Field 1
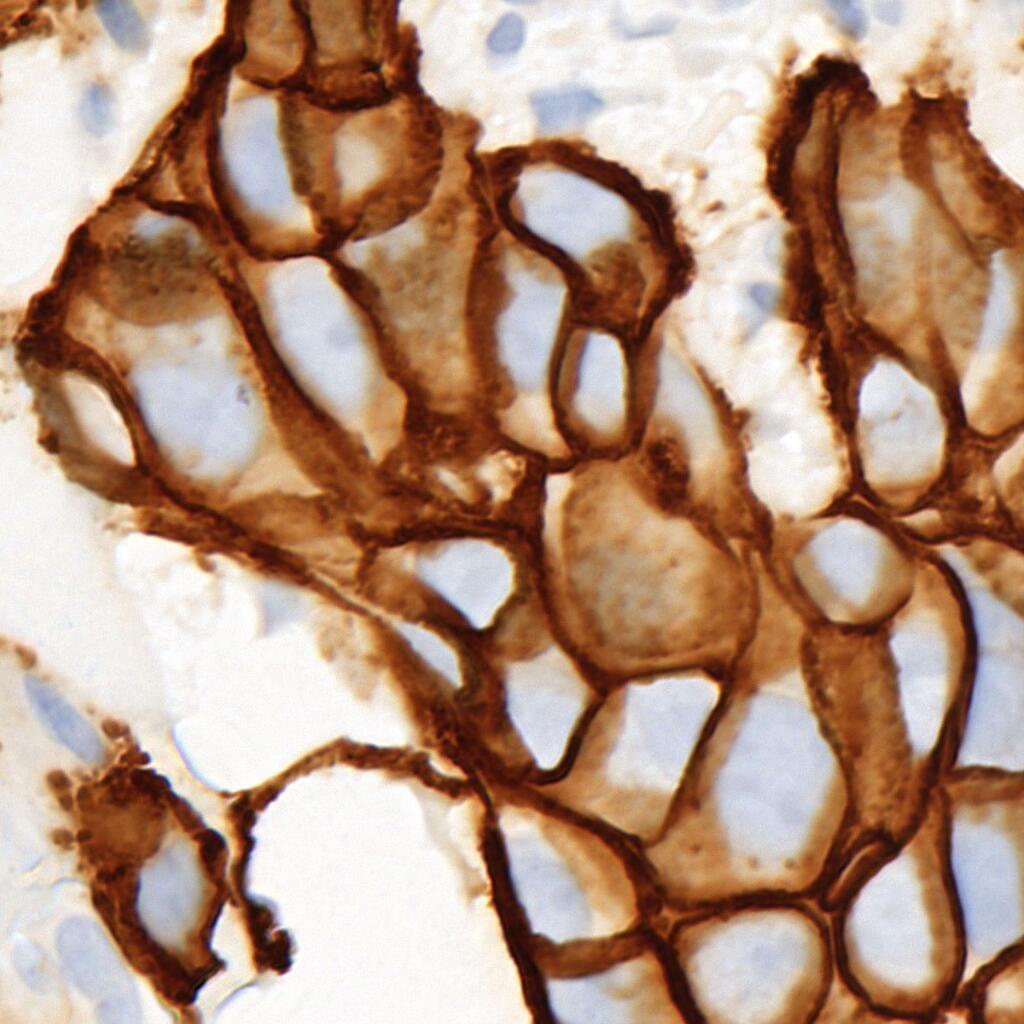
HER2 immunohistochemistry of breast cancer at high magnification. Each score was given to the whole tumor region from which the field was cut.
HER2 score of the region: 3+
Interpretation: positive
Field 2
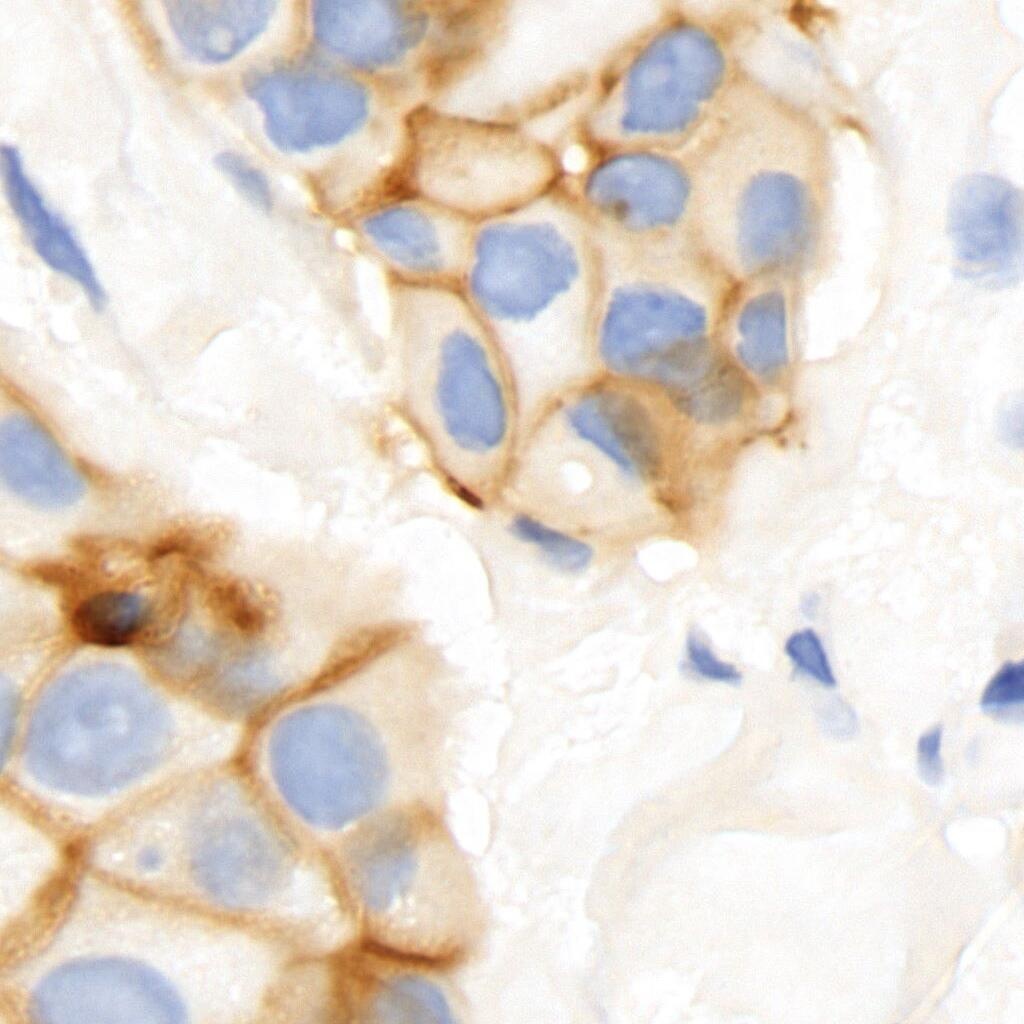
IHC score of the tumor region: 2+
Interpretation: equivocal